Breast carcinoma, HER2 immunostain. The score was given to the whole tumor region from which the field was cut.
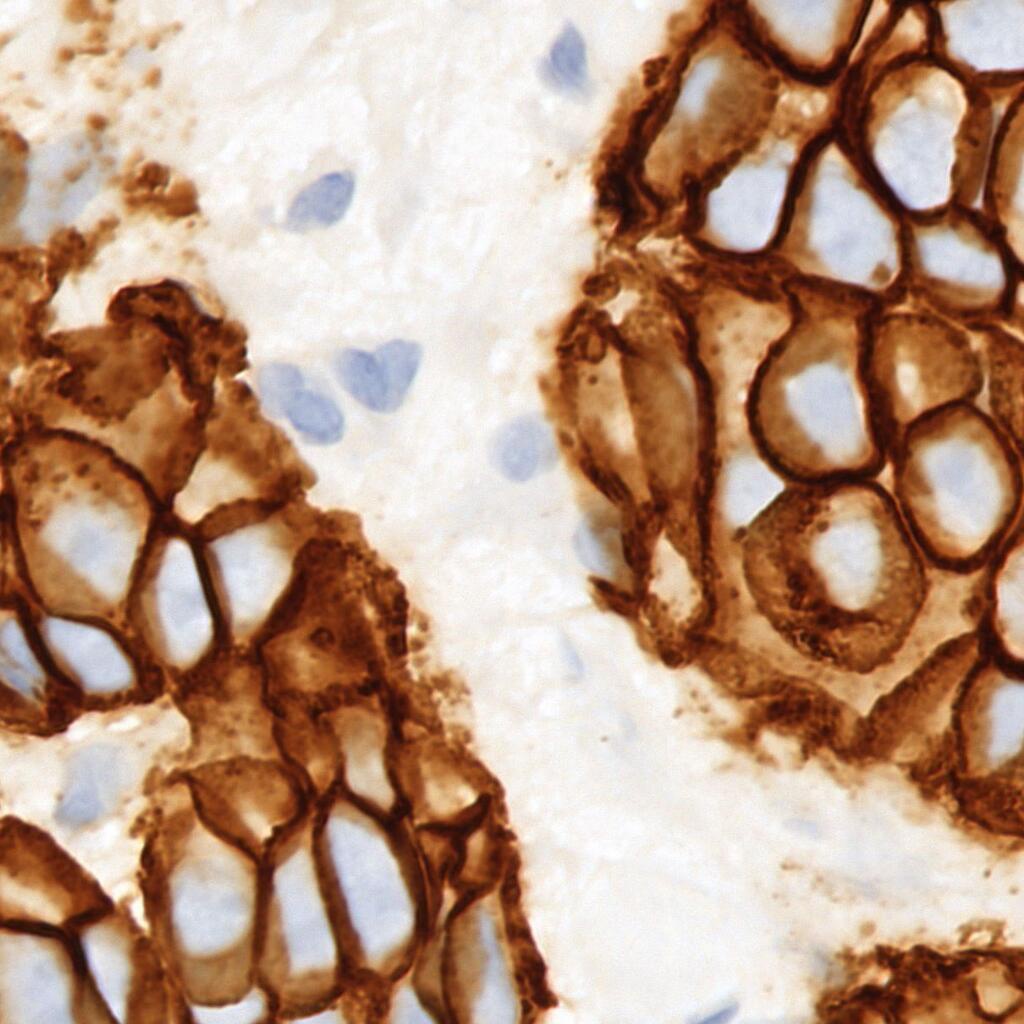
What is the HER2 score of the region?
HER2 score of the region: 3+, positive. This score means intense, complete circumferential membrane staining in over 10% of tumor cells.